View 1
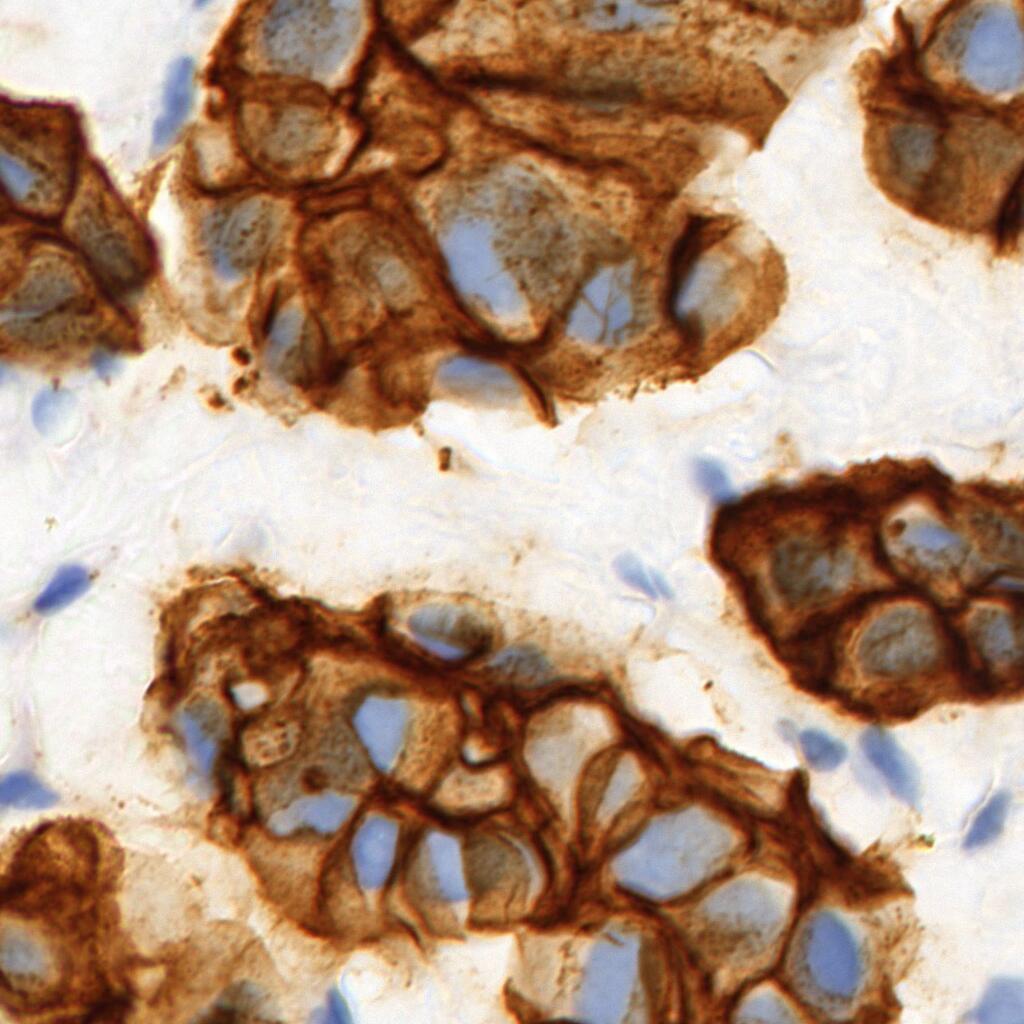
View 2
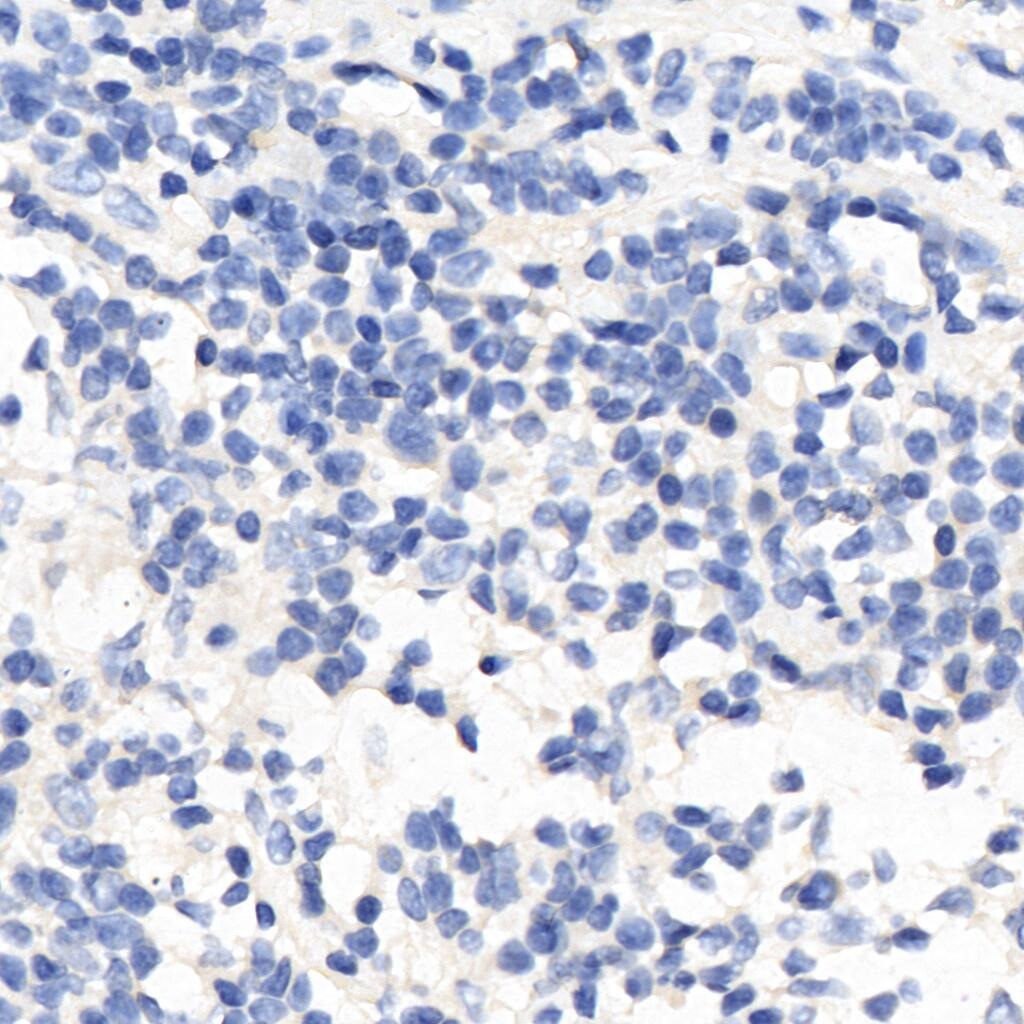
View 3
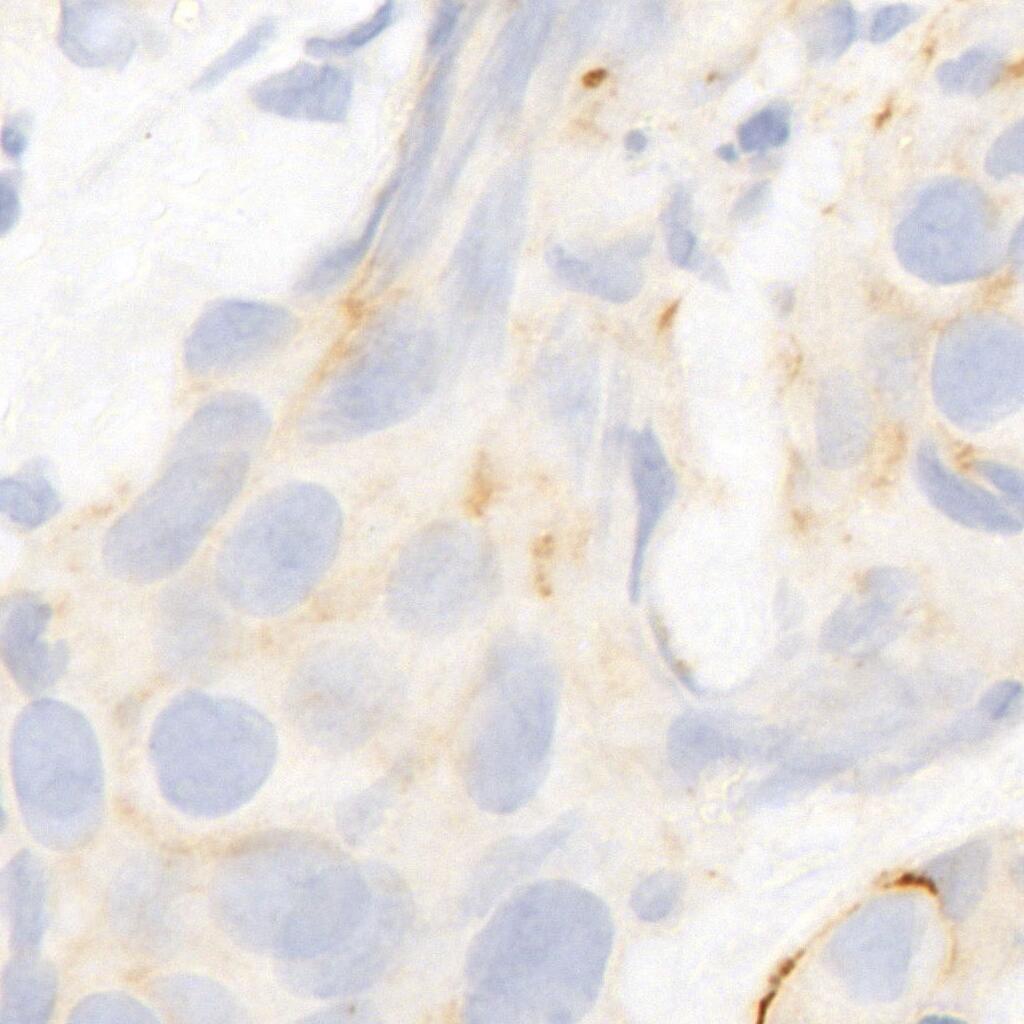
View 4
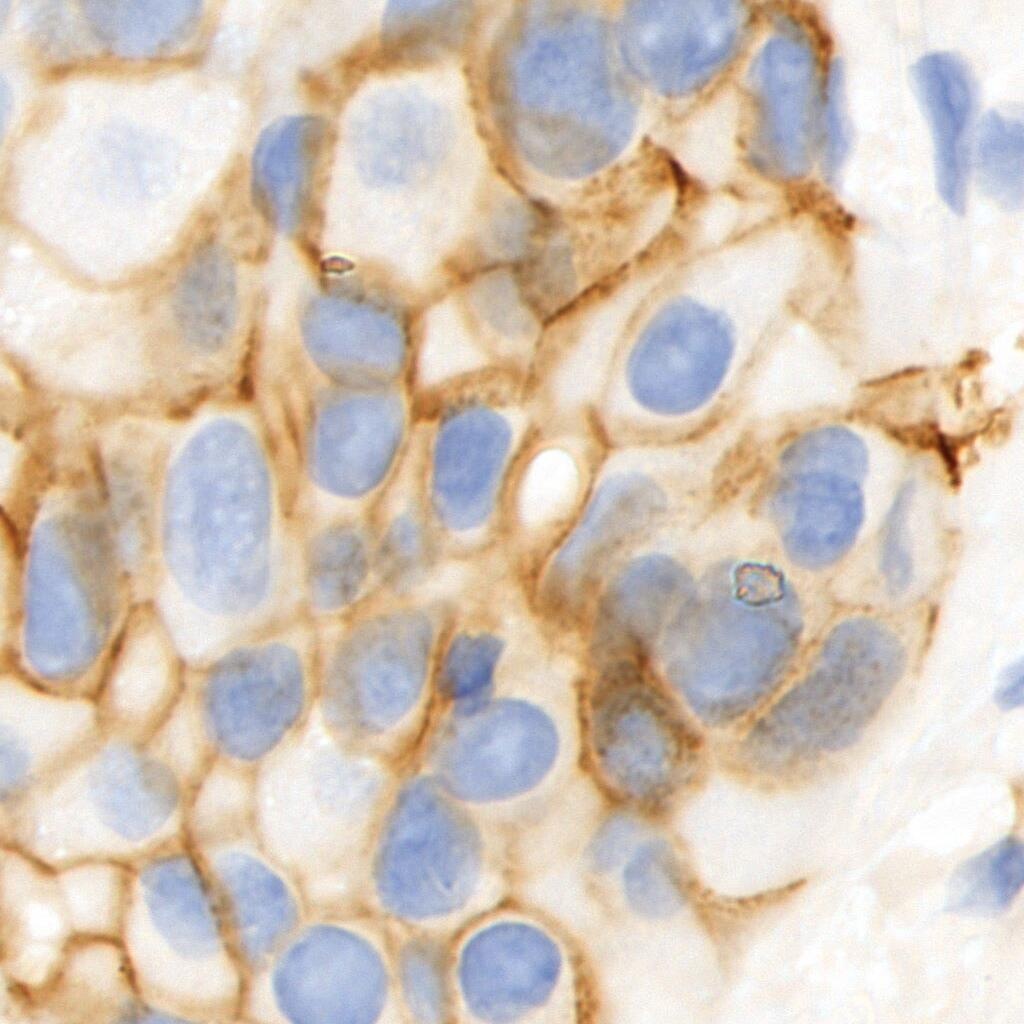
Immunostain for HER2 (ERBB2) on breast carcinoma, high-power view.
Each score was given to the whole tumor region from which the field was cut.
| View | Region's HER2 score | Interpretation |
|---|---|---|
| 1 | 3+ | positive |
| 2 | 0 | negative |
| 3 | 1+ | negative |
| 4 | 2+ | equivocal |